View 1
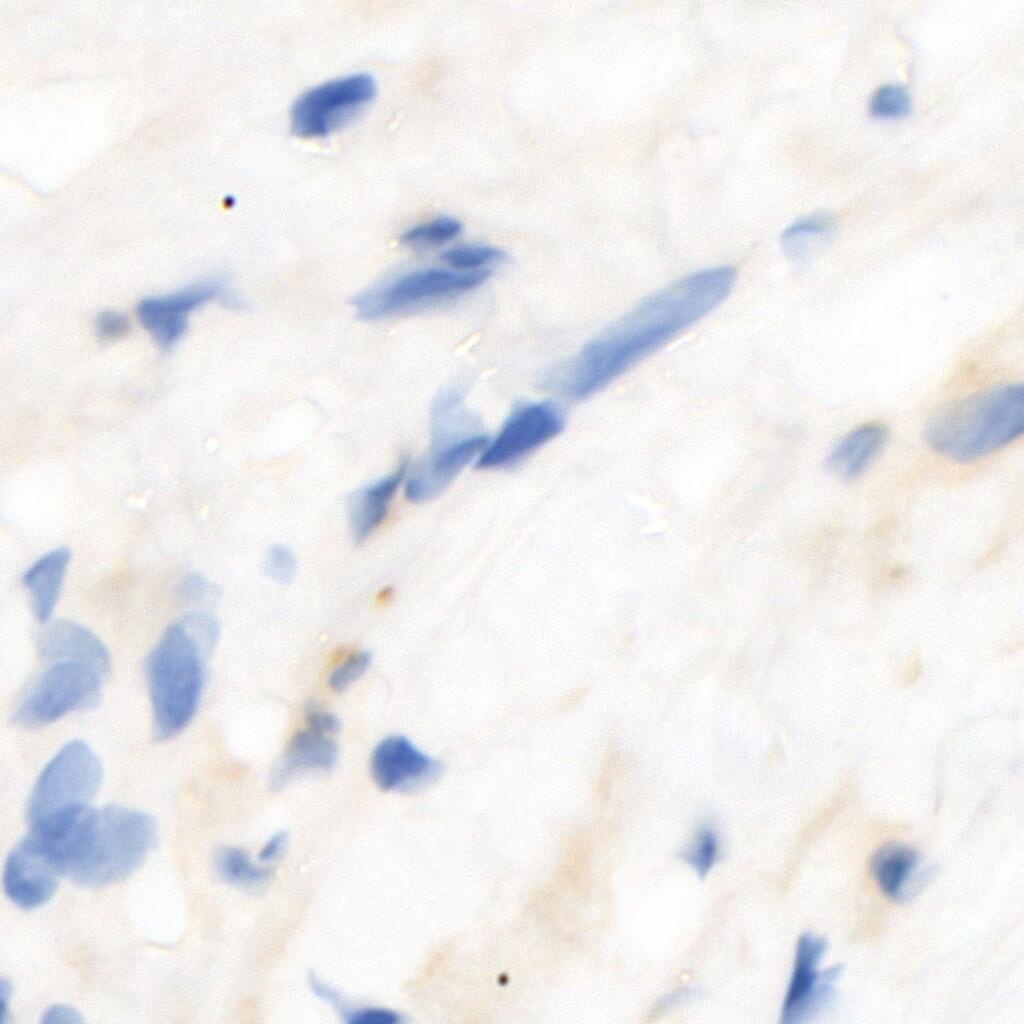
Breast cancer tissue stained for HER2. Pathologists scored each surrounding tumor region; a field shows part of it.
{"region_her2_score": "0", "interpretation": "negative"}
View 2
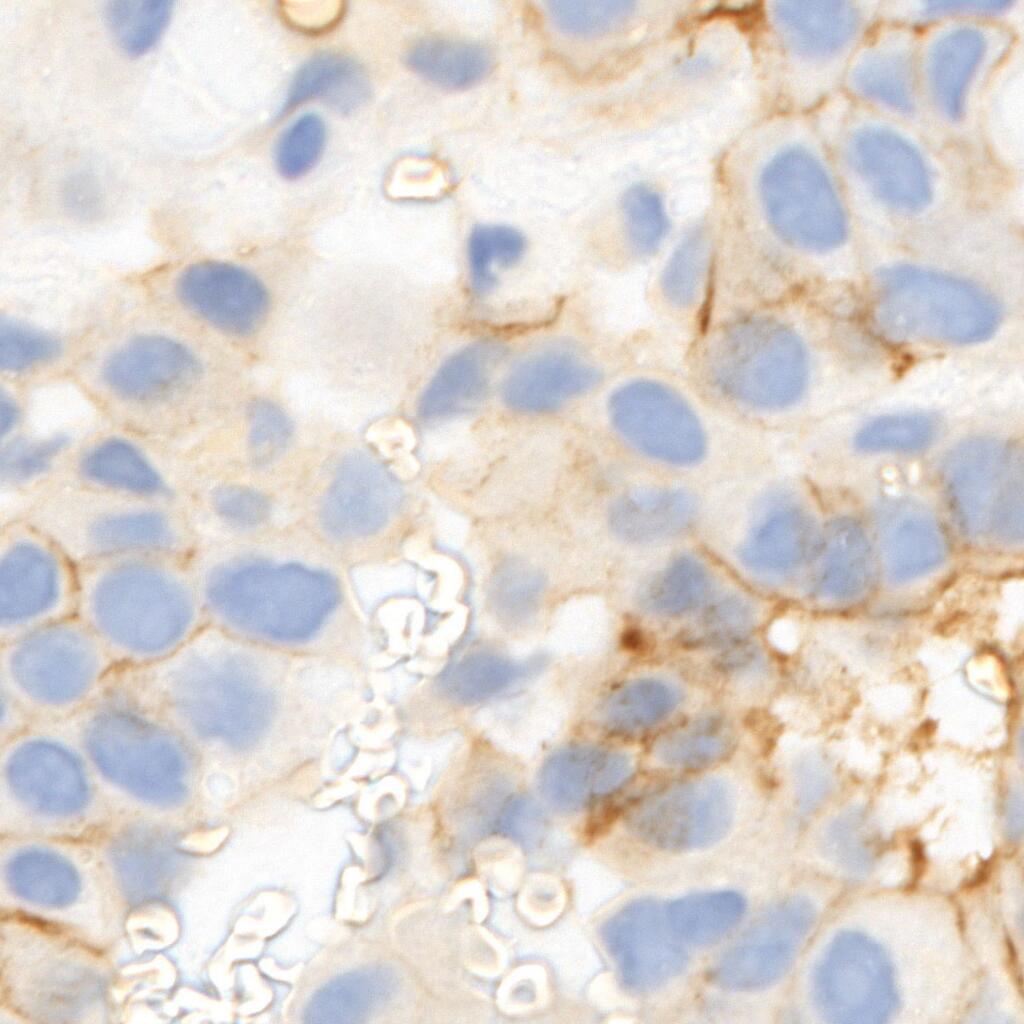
{"region_her2_ihc_score": "1+", "interpretation": "negative"}